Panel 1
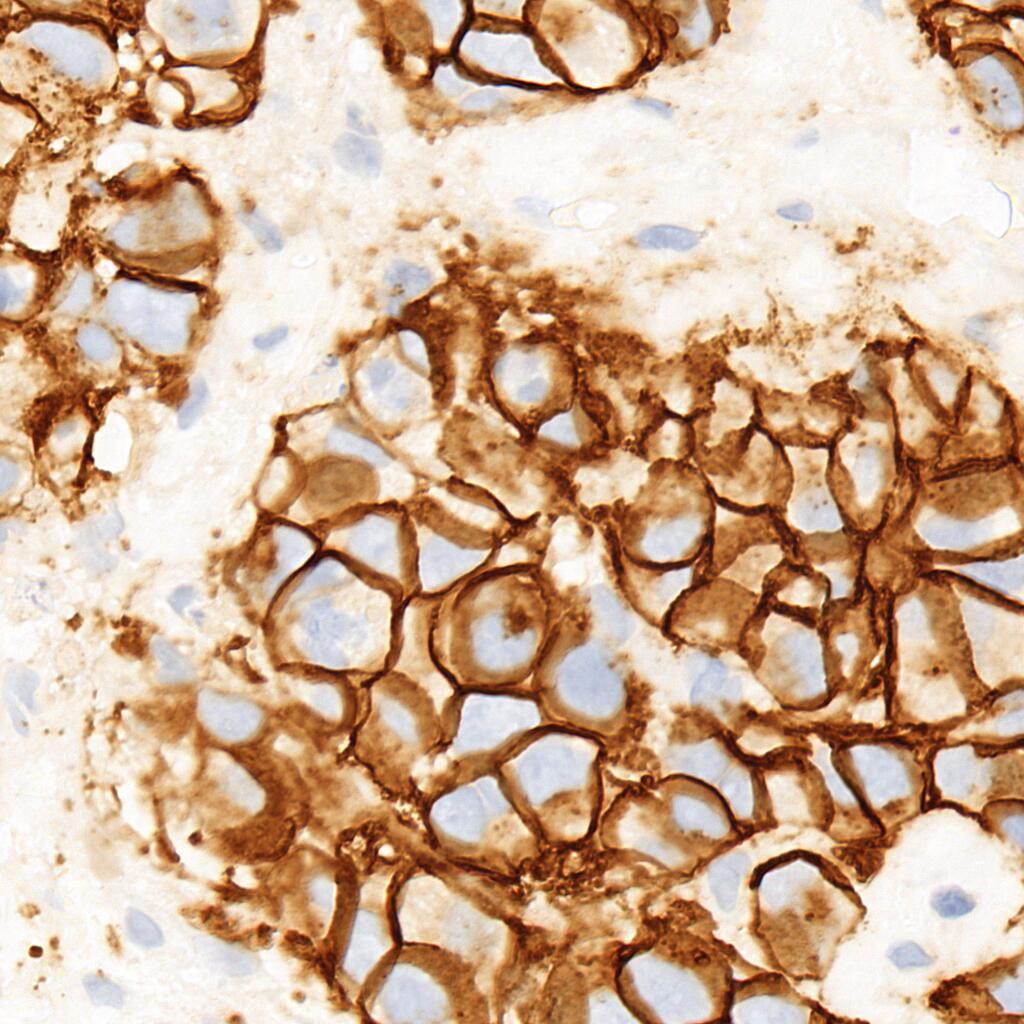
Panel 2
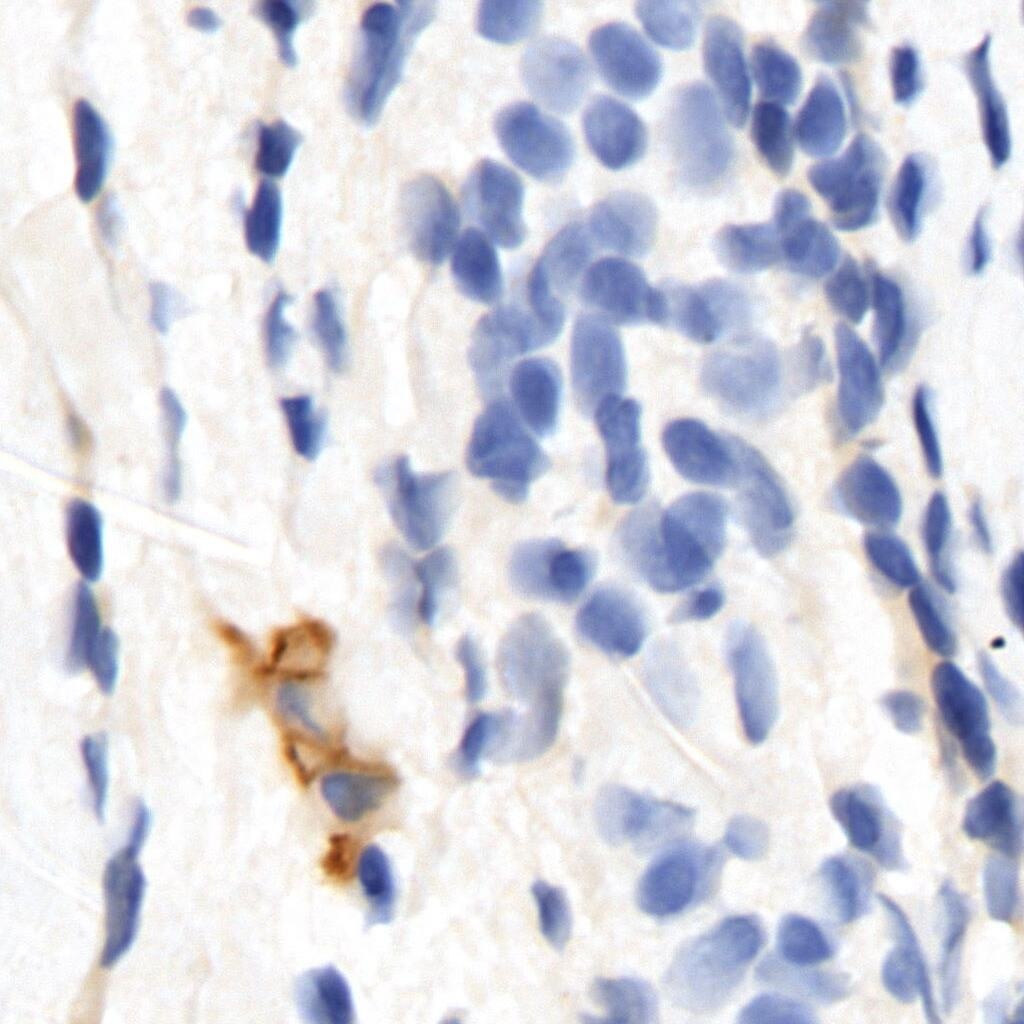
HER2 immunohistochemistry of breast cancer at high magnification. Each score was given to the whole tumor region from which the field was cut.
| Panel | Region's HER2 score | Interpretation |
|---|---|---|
| 1 | 3+ | positive |
| 2 | 0 | negative |